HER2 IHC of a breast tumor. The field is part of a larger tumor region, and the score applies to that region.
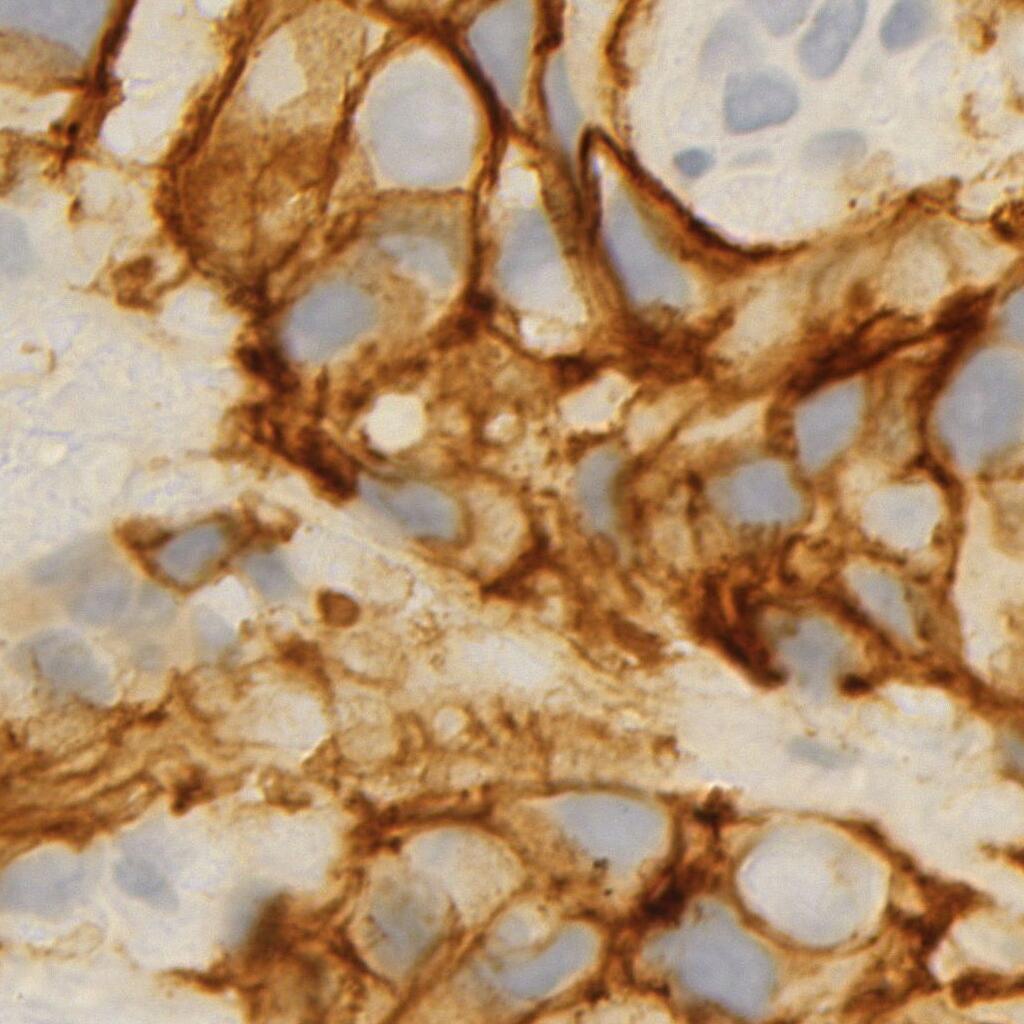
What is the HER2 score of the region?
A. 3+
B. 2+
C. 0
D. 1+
A. 3+